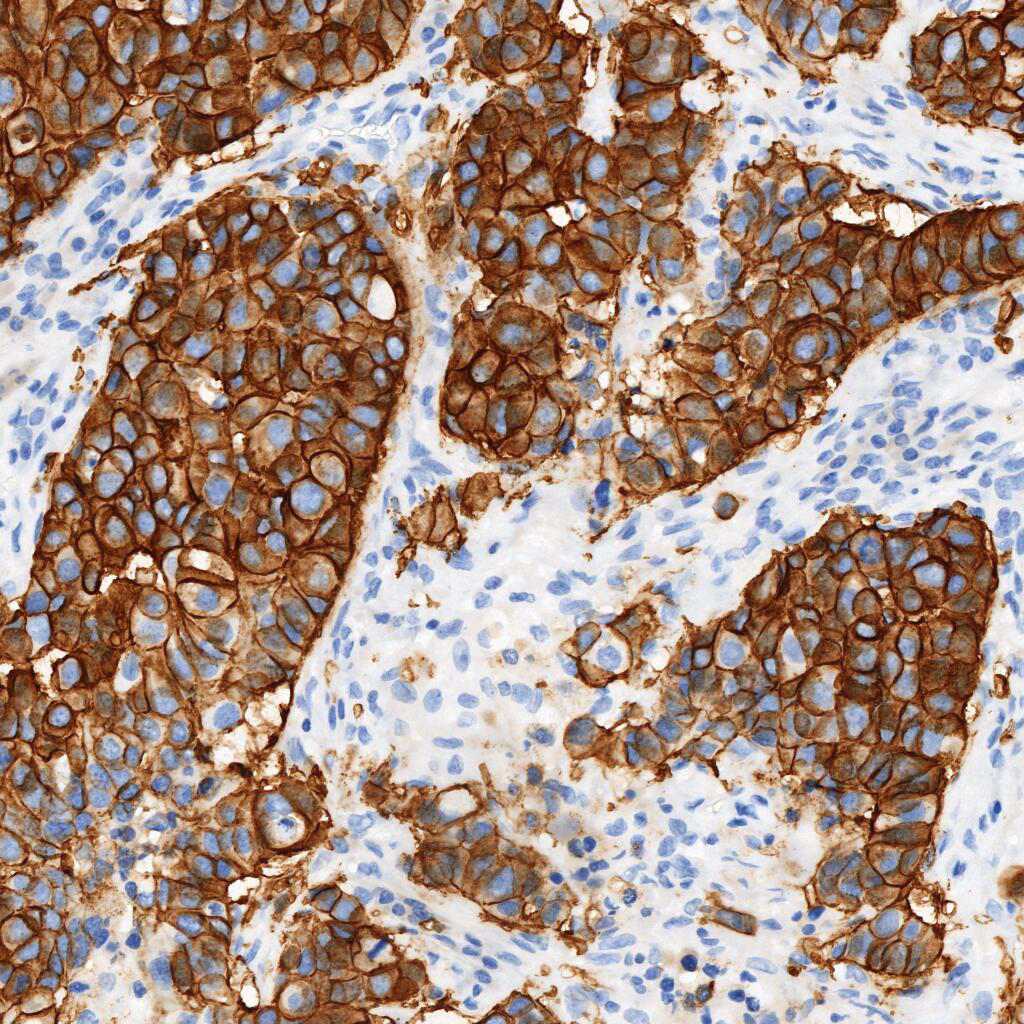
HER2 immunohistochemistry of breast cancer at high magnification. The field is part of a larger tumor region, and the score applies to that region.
The region is positive for HER2 by immunohistochemistry (score 3+).